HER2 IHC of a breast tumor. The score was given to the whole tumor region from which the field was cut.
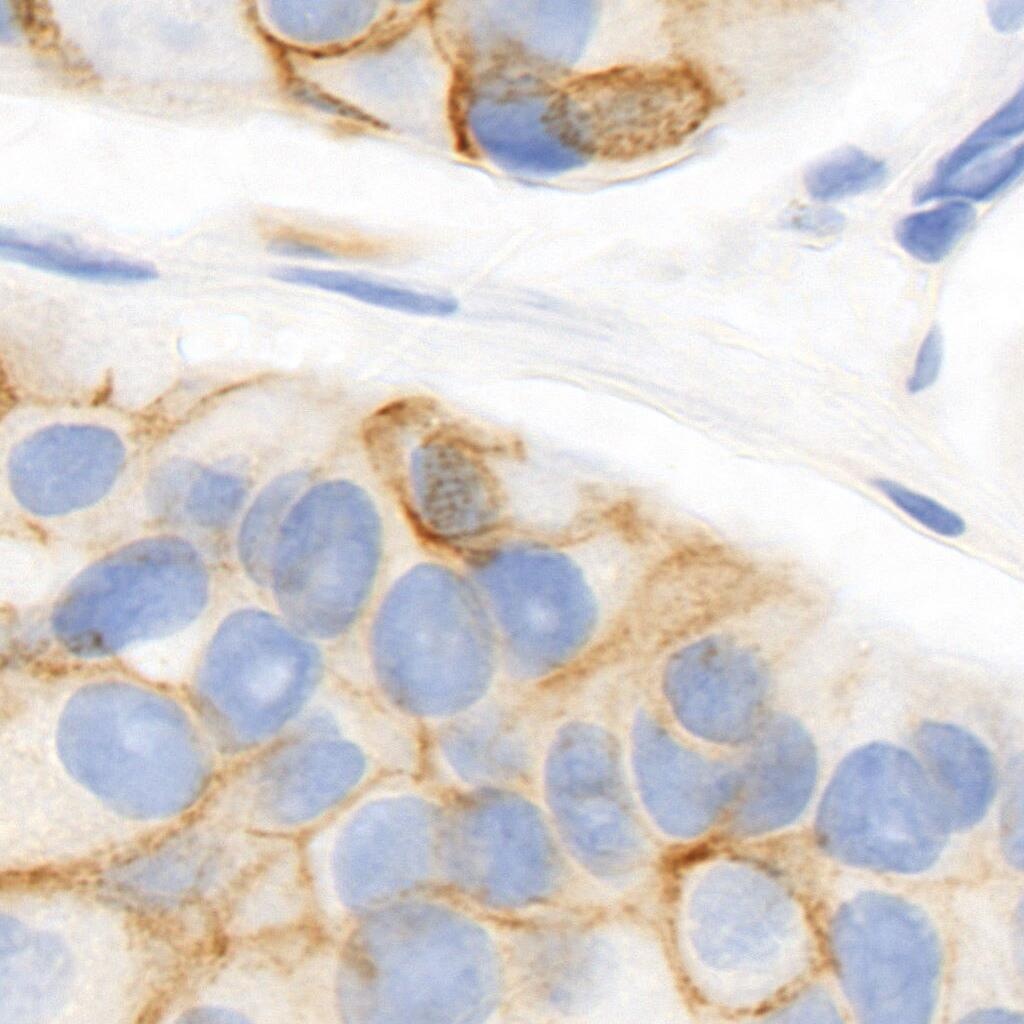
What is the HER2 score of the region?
IHC score of the tumor region: 2+ (equivocal). A patient's HER2 score is read over the whole tumor, not one field.